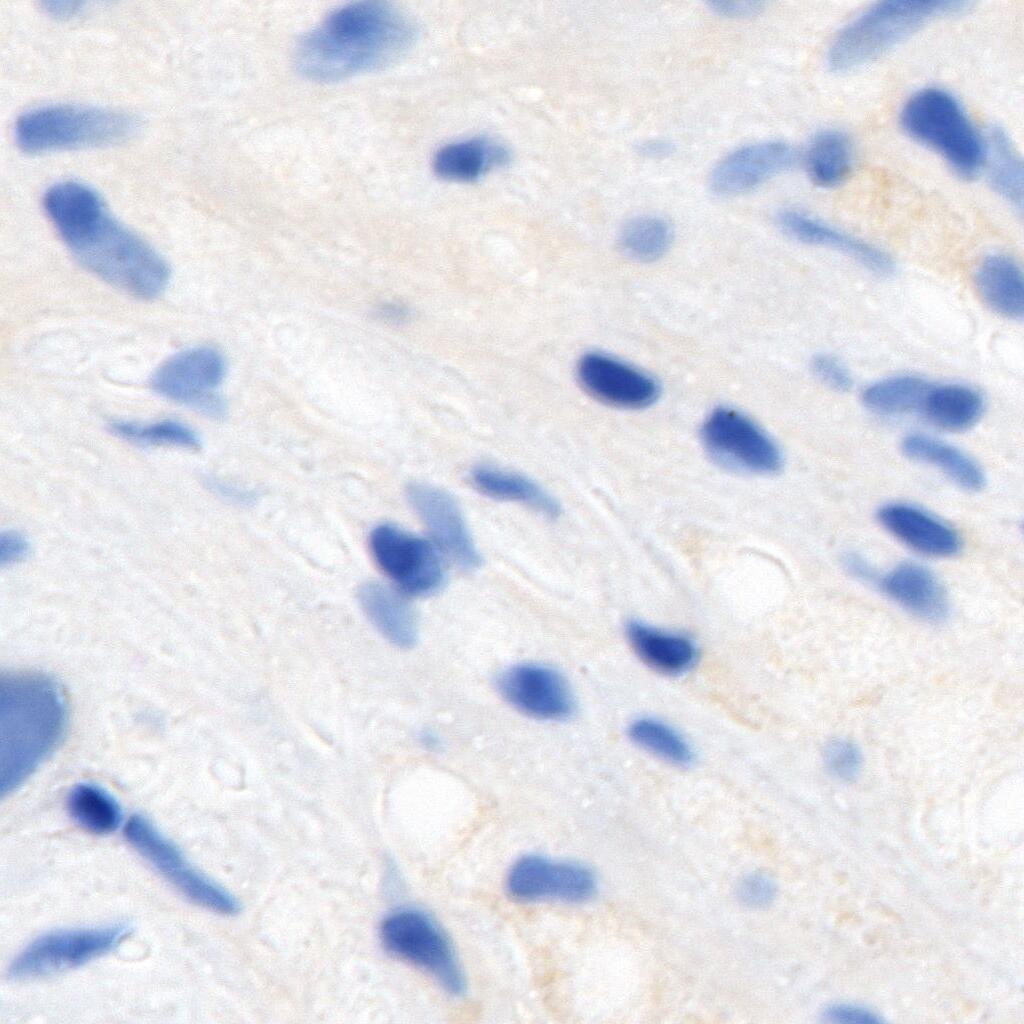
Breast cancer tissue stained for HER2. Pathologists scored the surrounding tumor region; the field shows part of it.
{"region_her2_ihc_score": "0", "interpretation": "negative"}